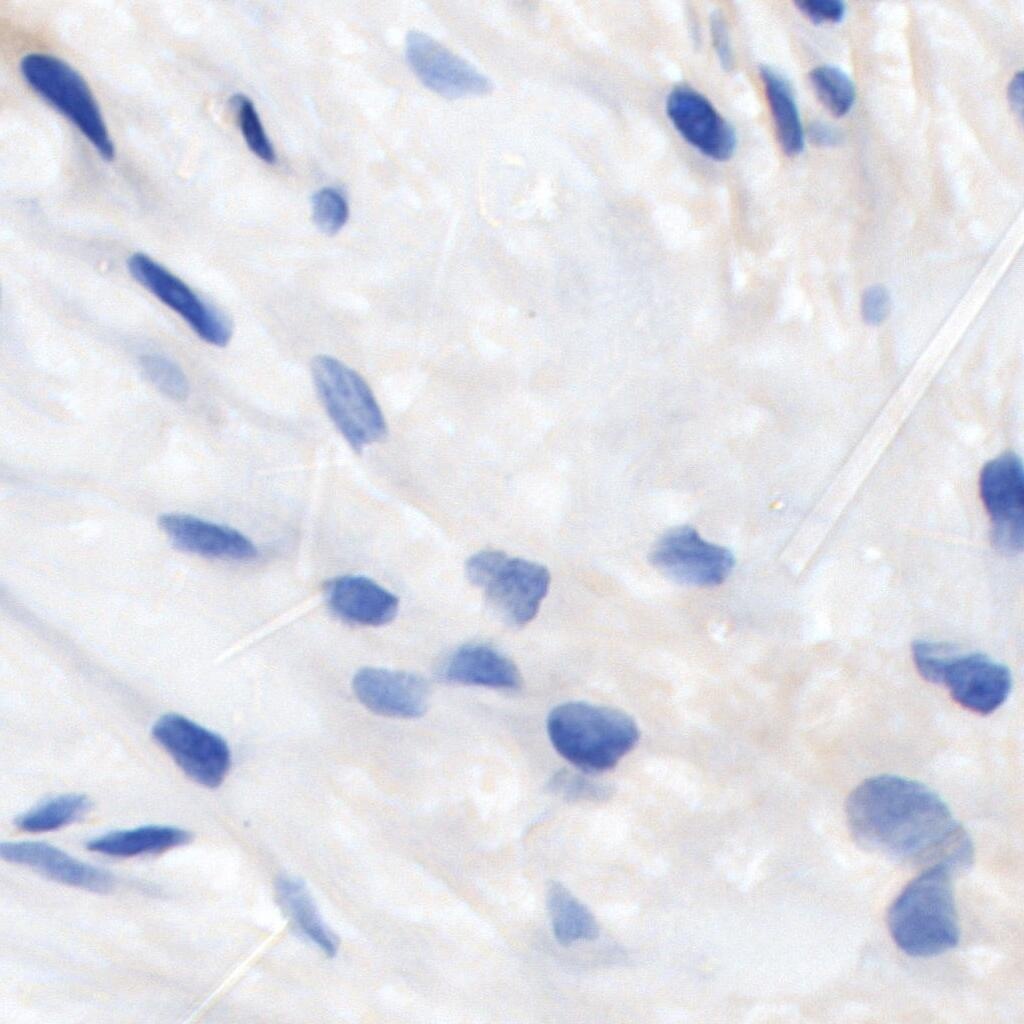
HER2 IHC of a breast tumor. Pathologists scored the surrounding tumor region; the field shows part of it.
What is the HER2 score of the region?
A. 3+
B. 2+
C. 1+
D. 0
D. 0